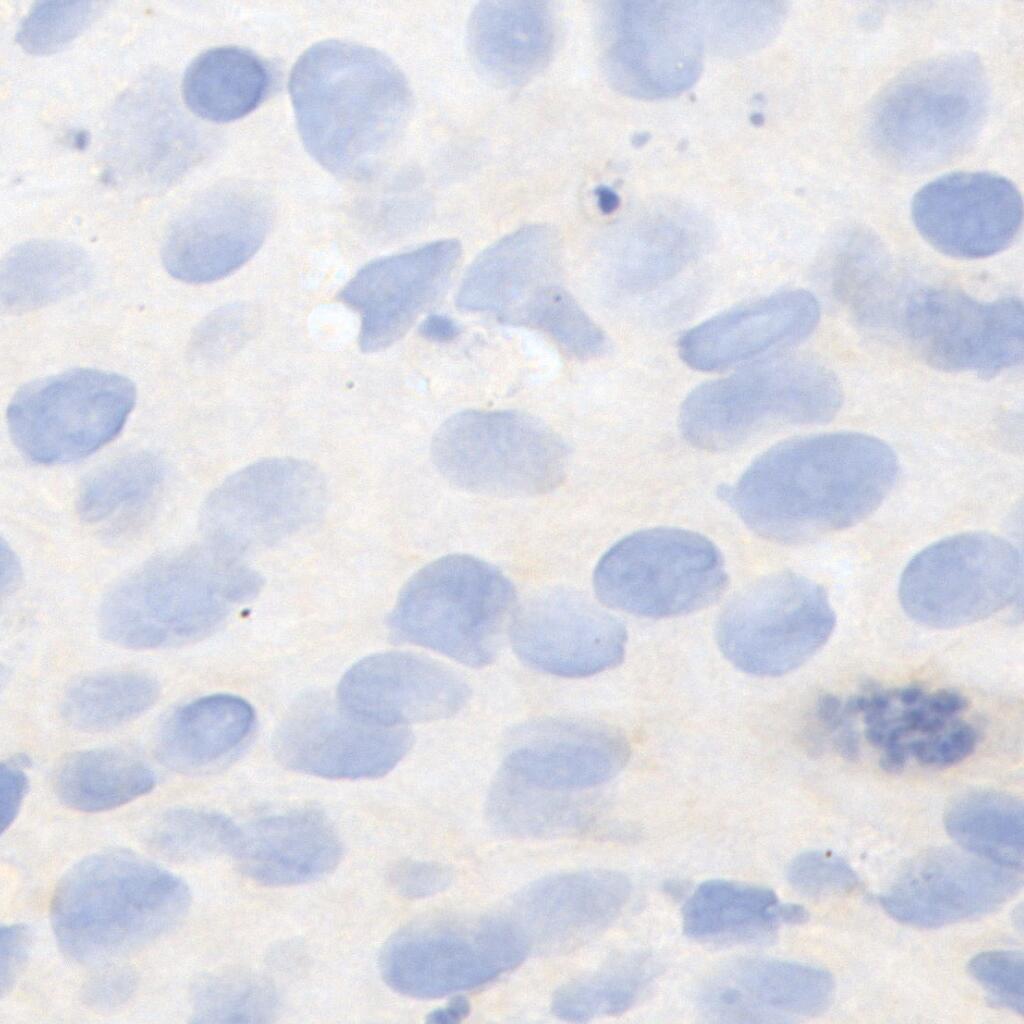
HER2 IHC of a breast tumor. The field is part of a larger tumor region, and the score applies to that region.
HER2 score of the region: 0, negative.